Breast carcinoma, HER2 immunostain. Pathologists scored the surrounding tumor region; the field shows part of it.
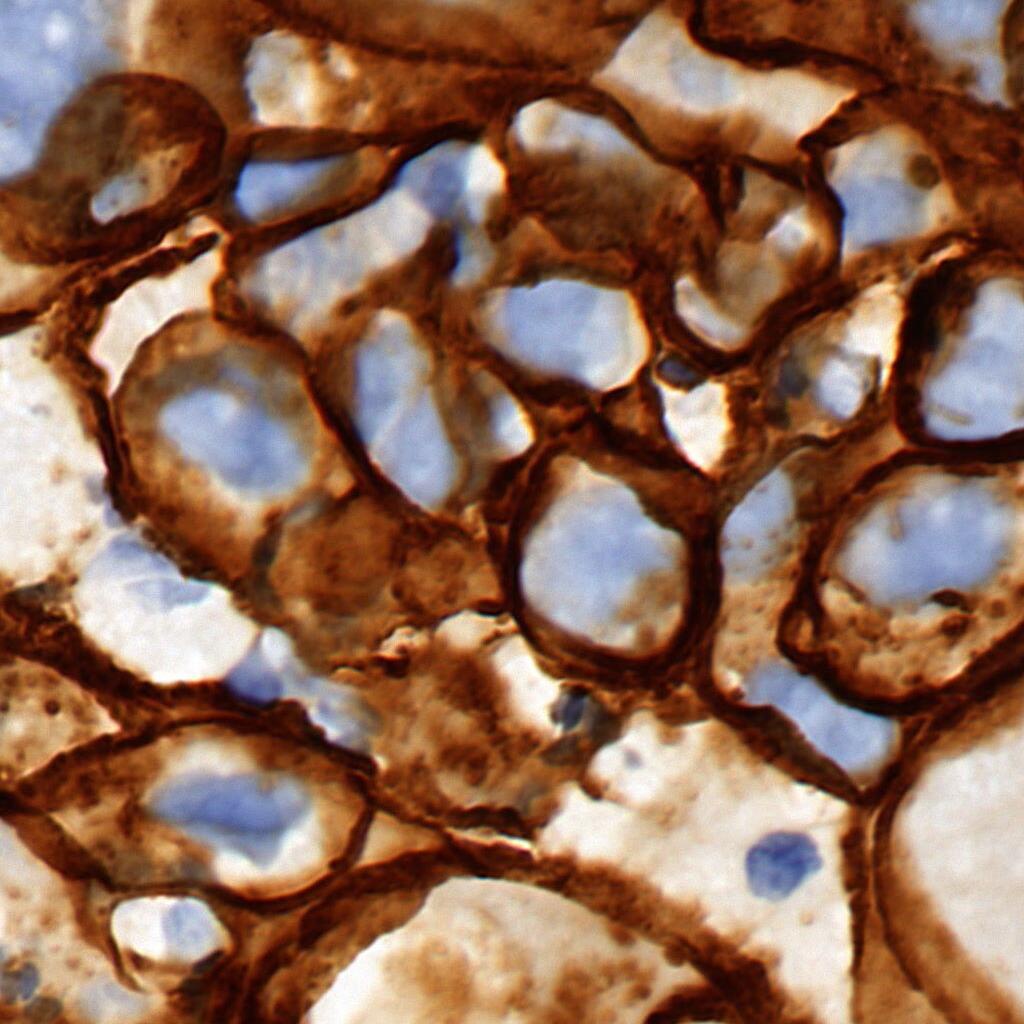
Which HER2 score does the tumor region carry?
IHC score of the tumor region: 3+, positive.